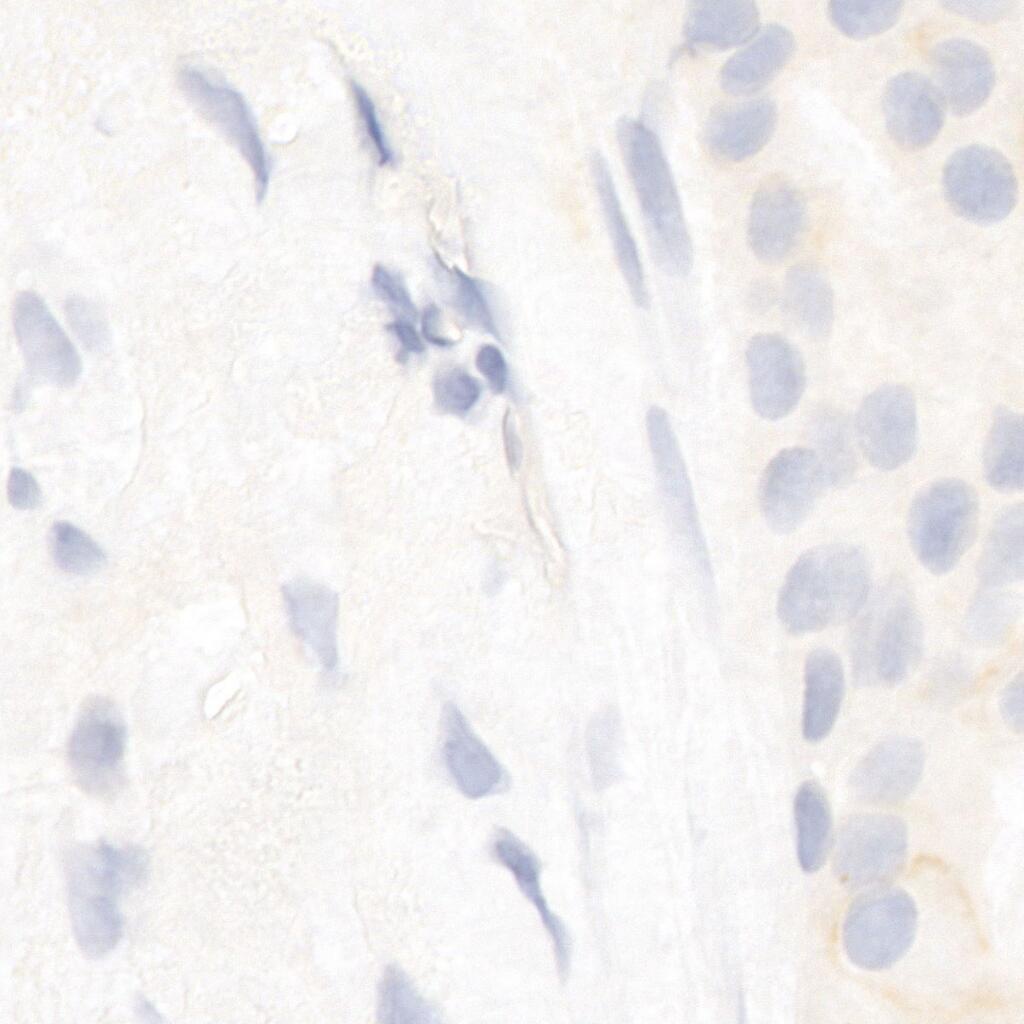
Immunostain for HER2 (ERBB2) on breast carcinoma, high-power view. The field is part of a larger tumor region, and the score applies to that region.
The region scores 0, which is negative.